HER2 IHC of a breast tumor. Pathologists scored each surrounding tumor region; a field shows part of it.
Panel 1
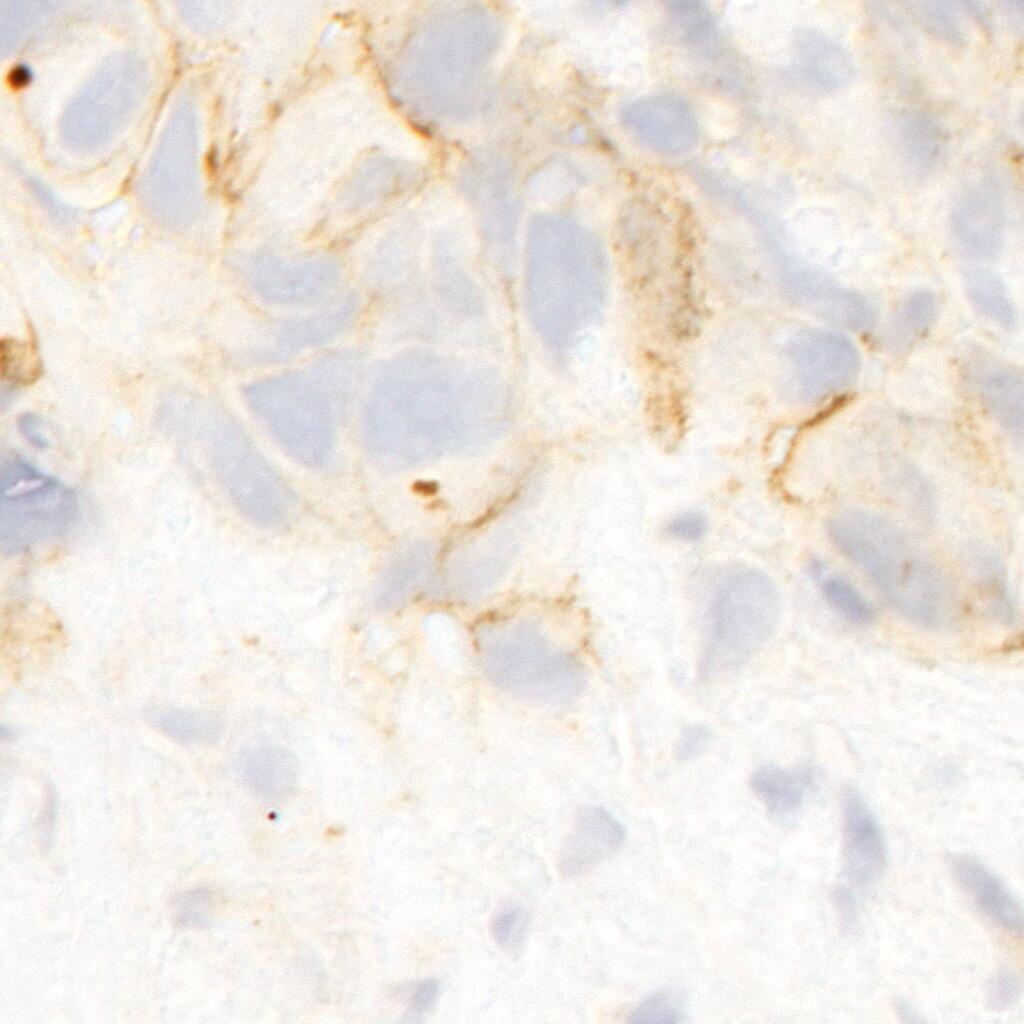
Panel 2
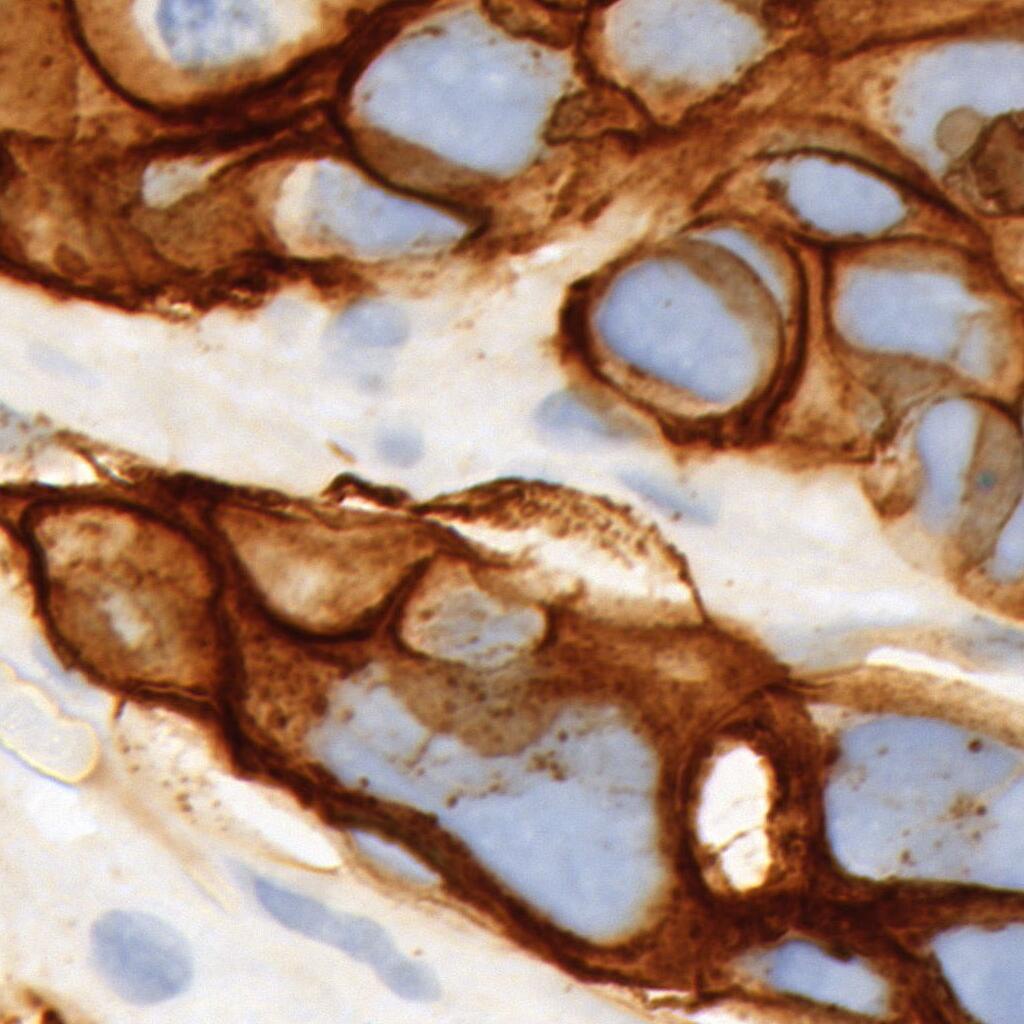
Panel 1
{"region_her2_score": "1+", "interpretation": "negative"}
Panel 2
{"region_her2_ihc_score": "3+", "interpretation": "positive"}